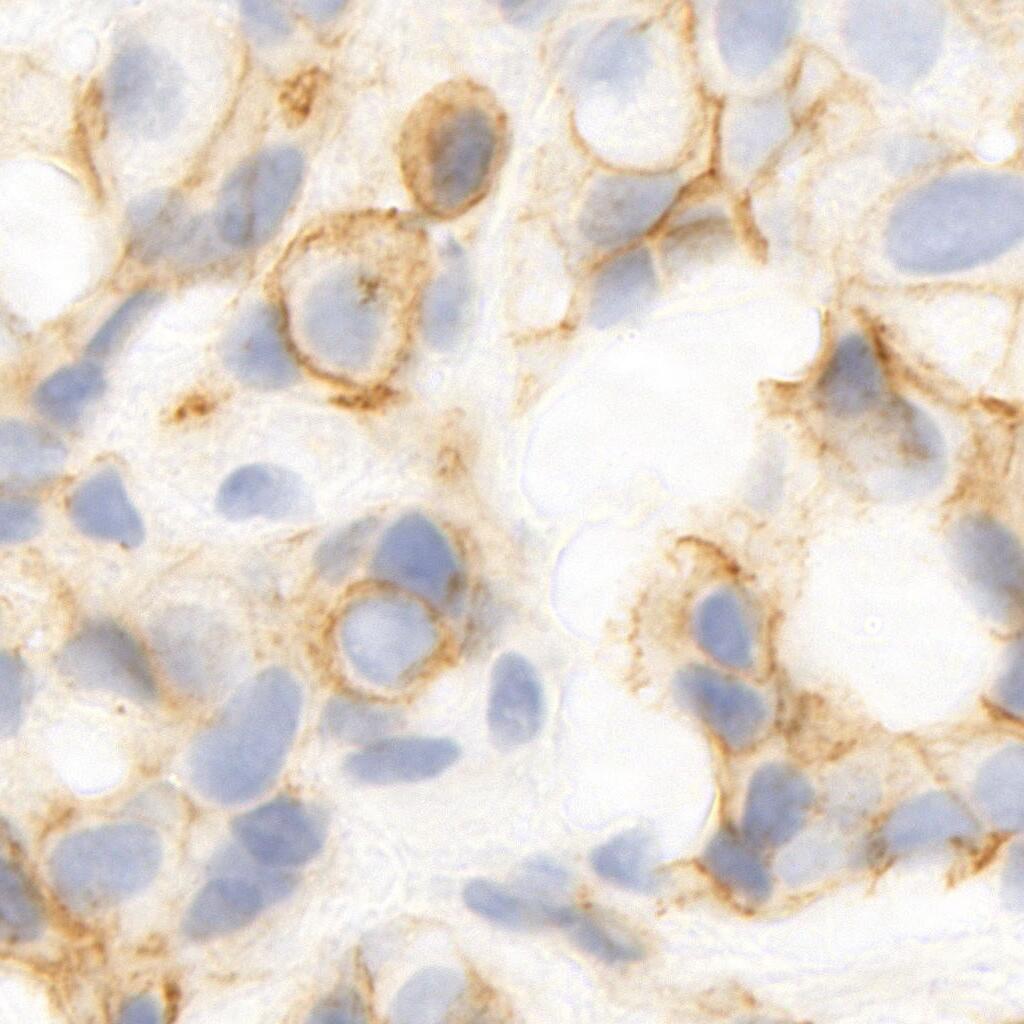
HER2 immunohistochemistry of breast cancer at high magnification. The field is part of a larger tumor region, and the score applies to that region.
Region's HER2 IHC score: 1+
Interpretation: negative